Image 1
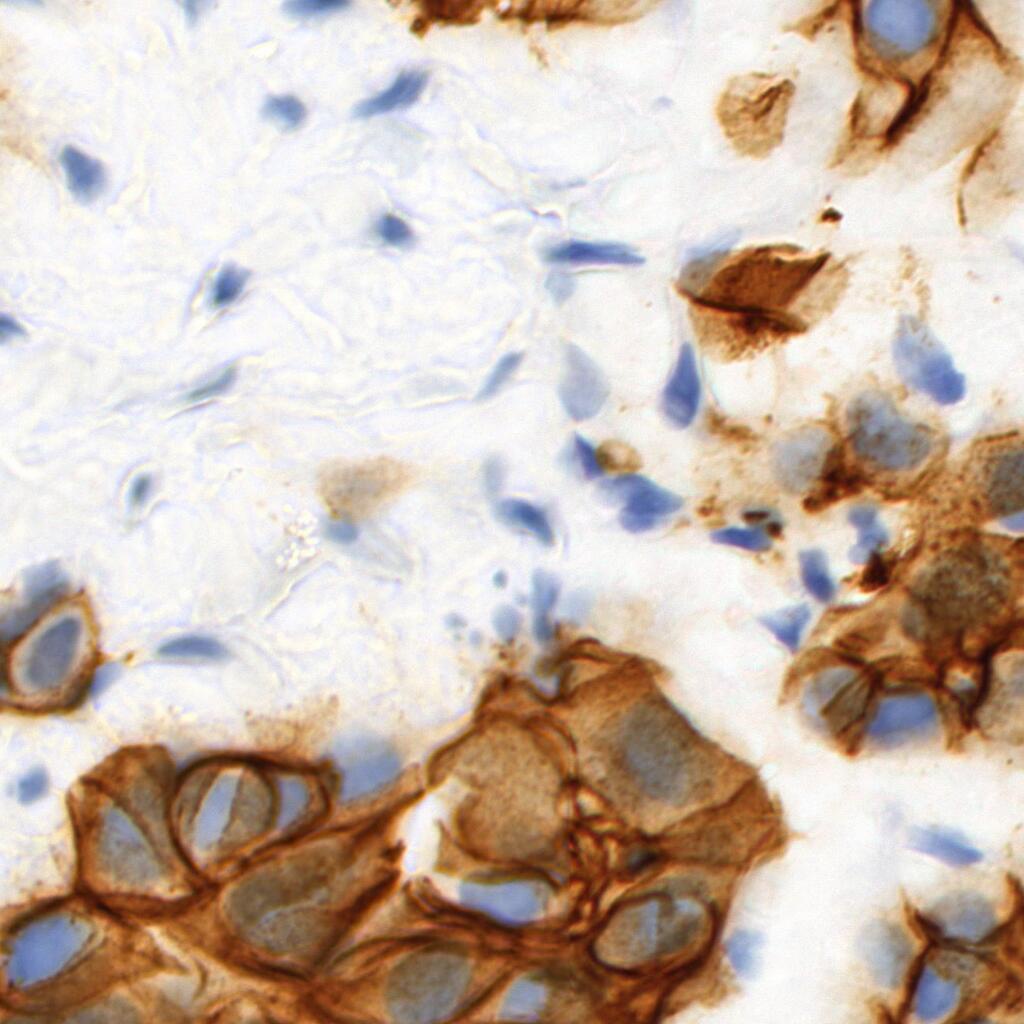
Immunostain for HER2 (ERBB2) on breast carcinoma, high-power view.
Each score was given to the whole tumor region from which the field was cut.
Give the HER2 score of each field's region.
Region's HER2 IHC score: 3+ (positive).
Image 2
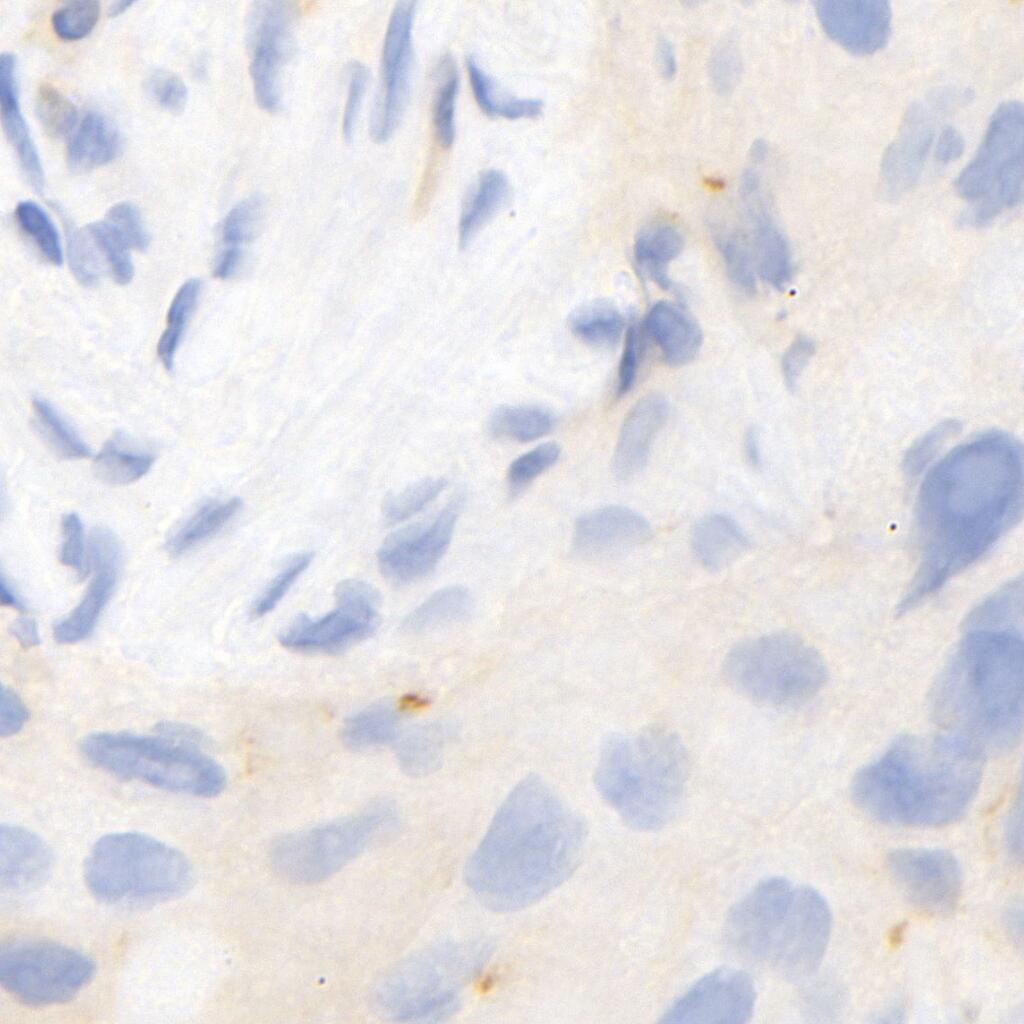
HER2 score of the region: 0, negative.
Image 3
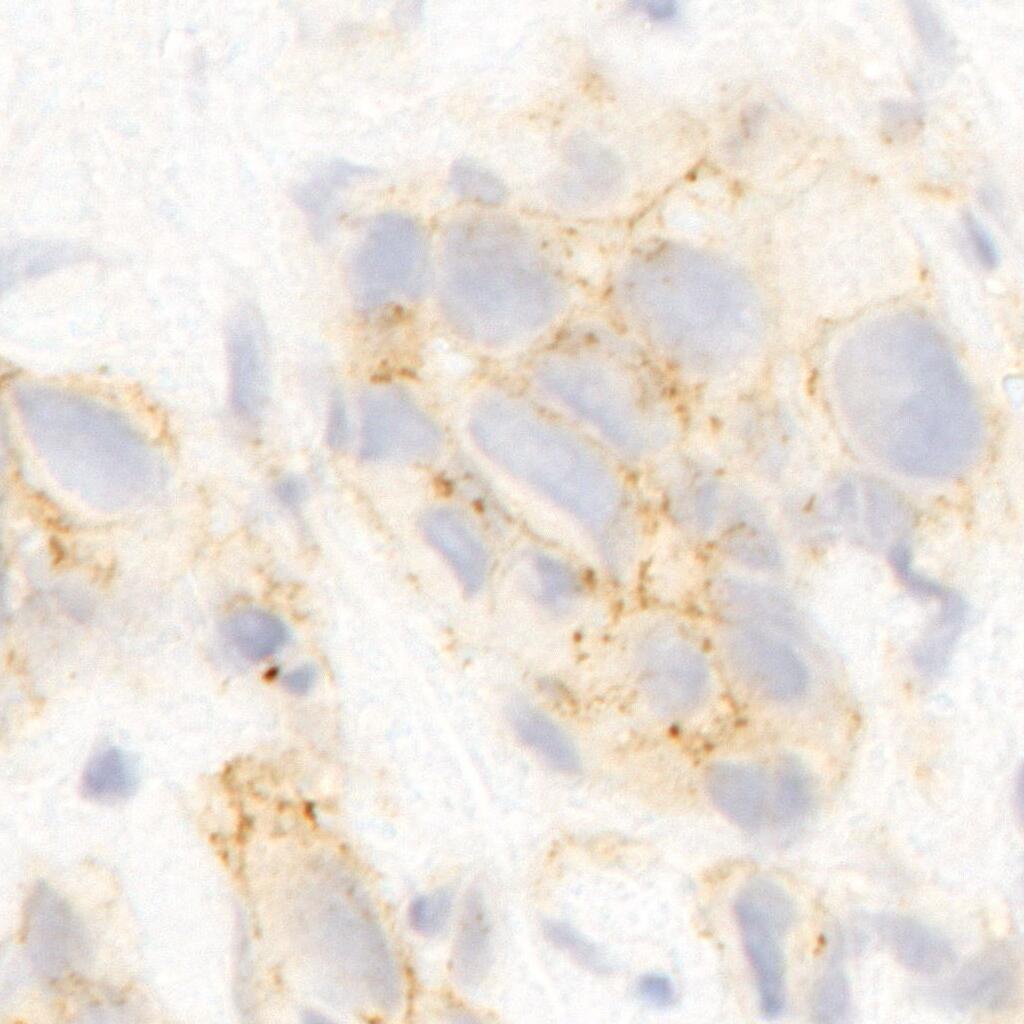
The region scores 1+, a score defined as faint or weak, incomplete membrane staining. The result is negative.